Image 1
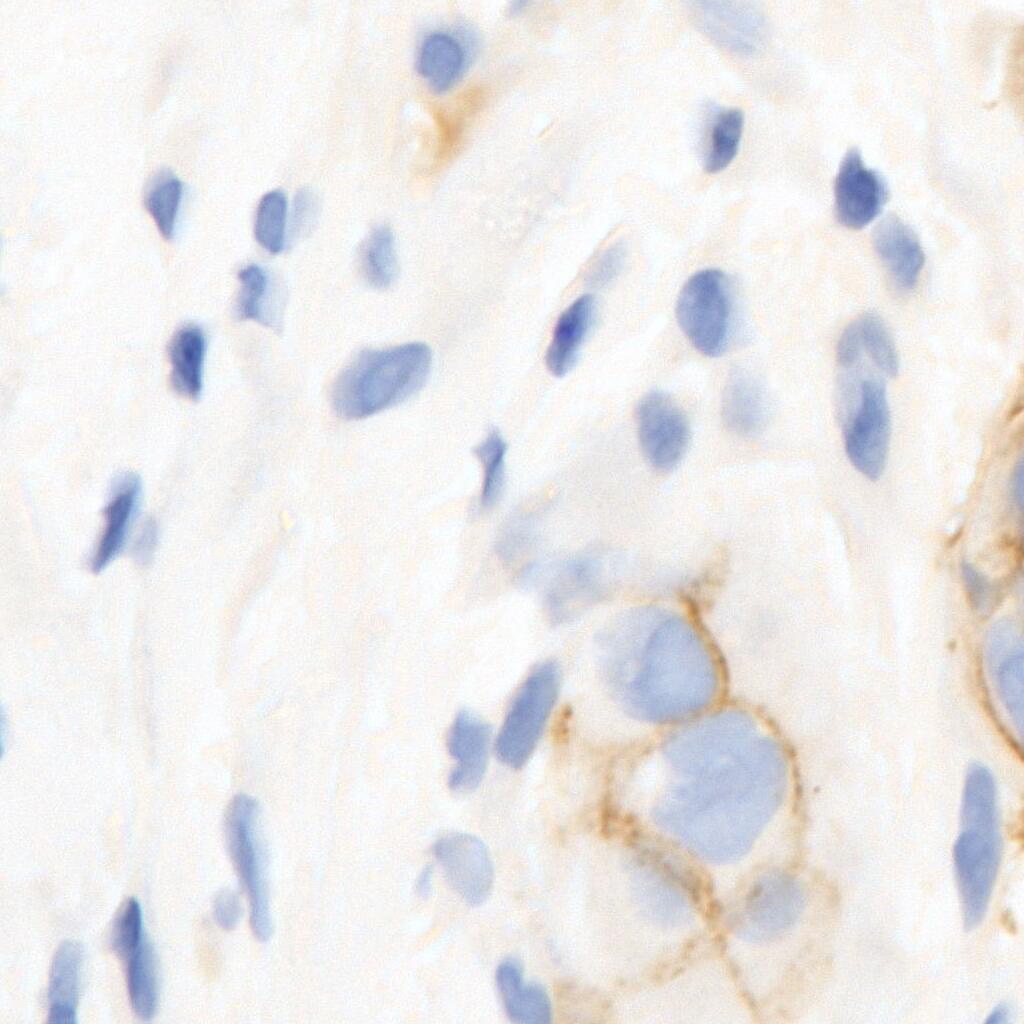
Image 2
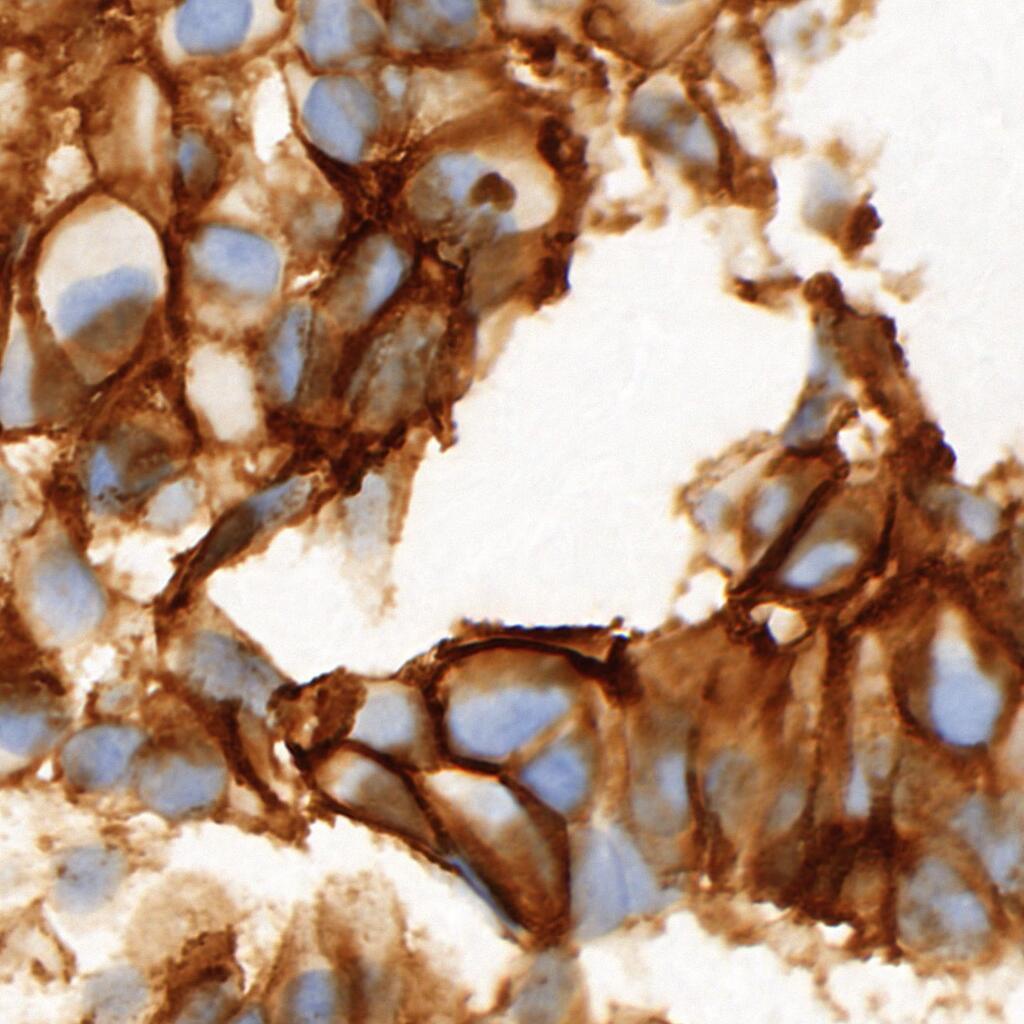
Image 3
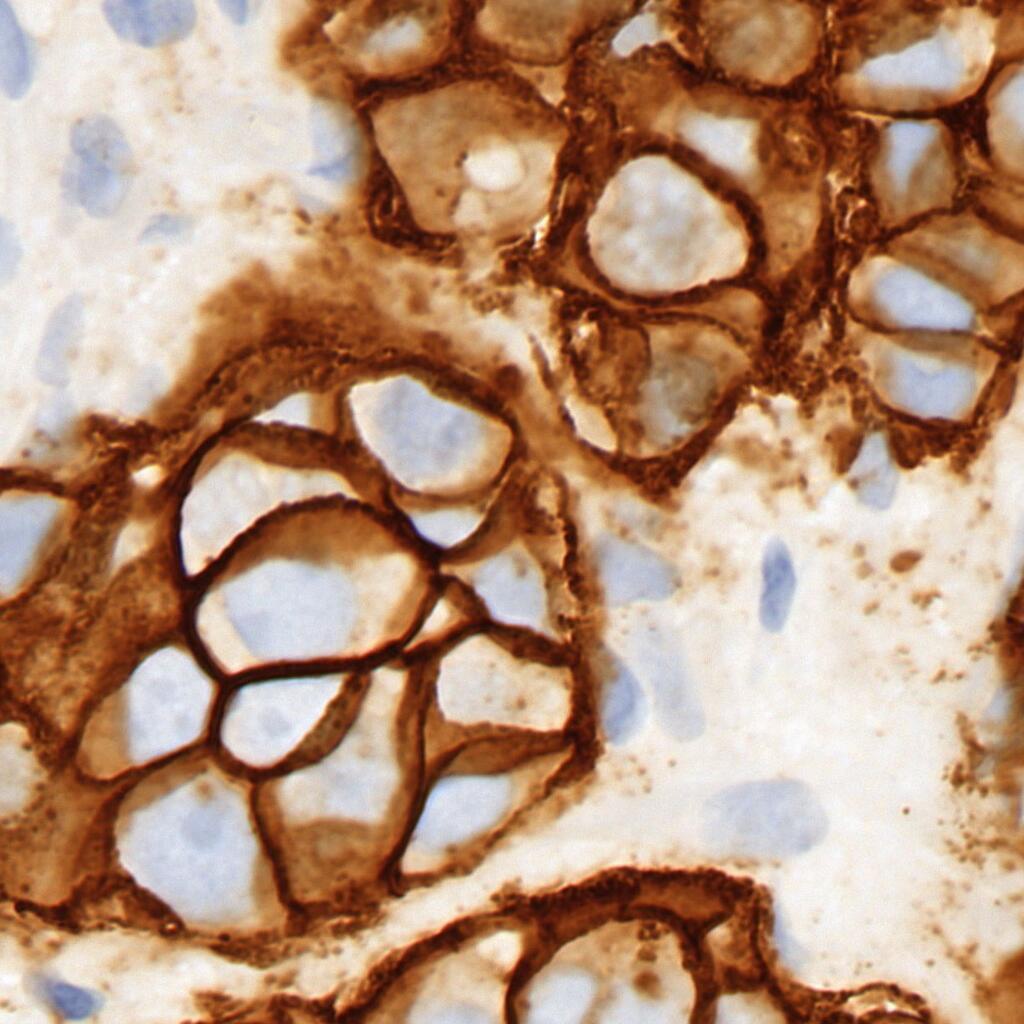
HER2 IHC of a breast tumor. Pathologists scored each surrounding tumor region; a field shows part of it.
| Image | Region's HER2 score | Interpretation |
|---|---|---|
| 1 | 1+ | negative |
| 2 | 3+ | positive |
| 3 | 3+ | positive |